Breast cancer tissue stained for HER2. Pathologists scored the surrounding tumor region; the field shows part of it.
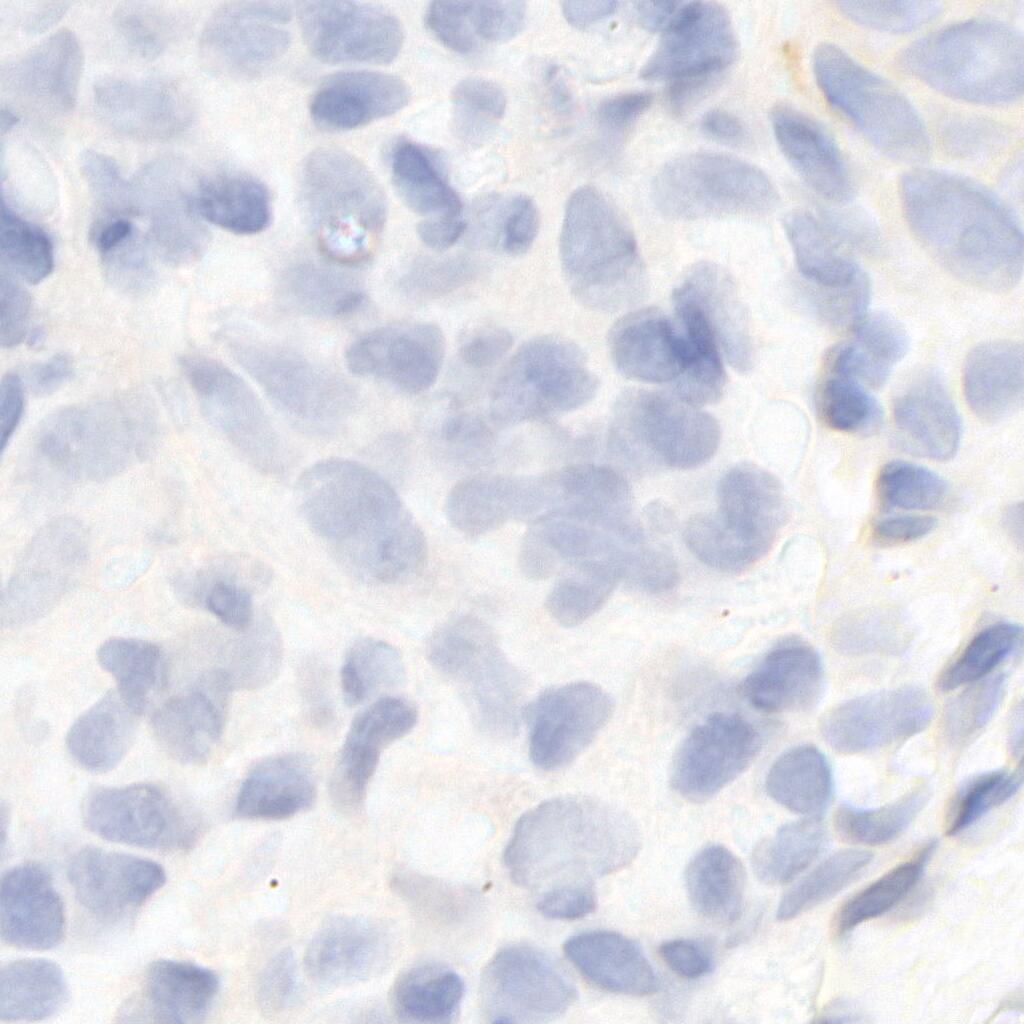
The region is negative for HER2 by immunohistochemistry (score 0).